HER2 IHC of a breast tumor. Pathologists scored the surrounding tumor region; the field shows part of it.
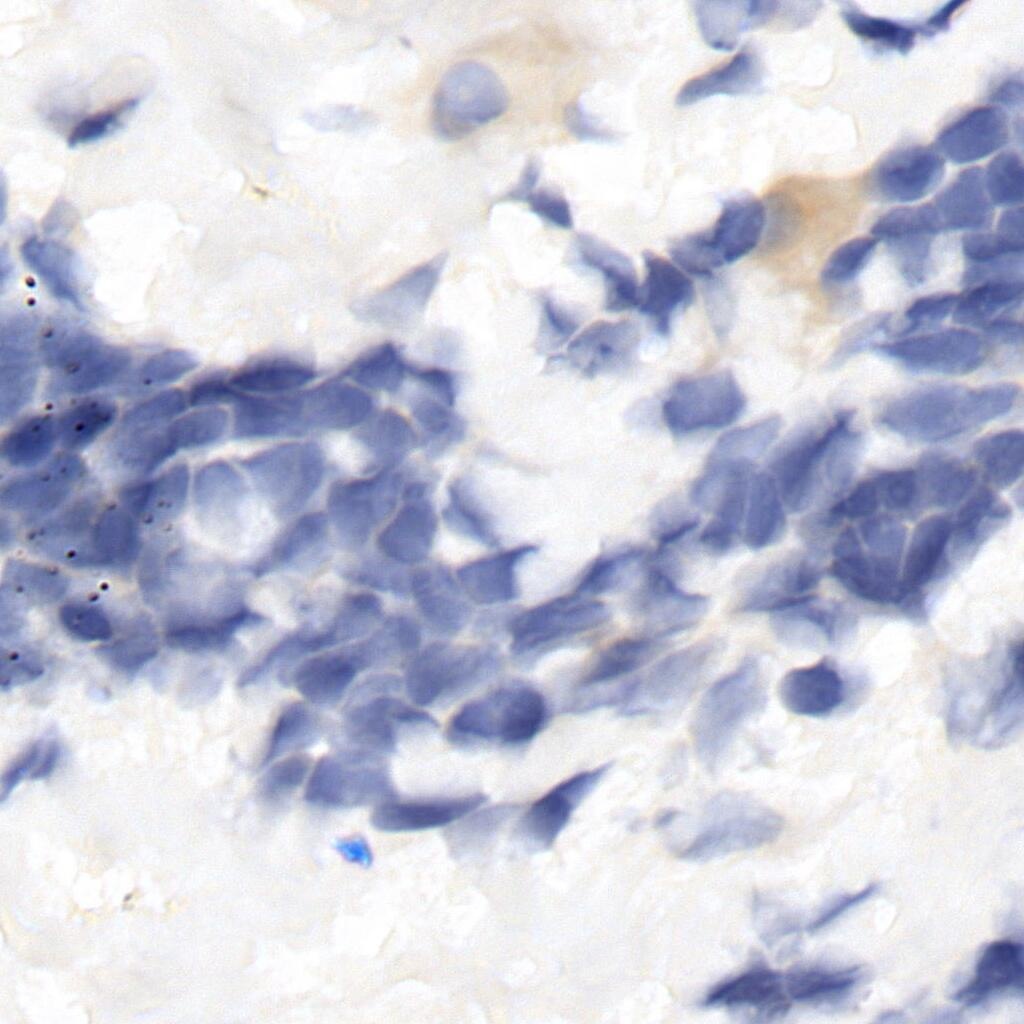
HER2 score of the region: 0 (negative).